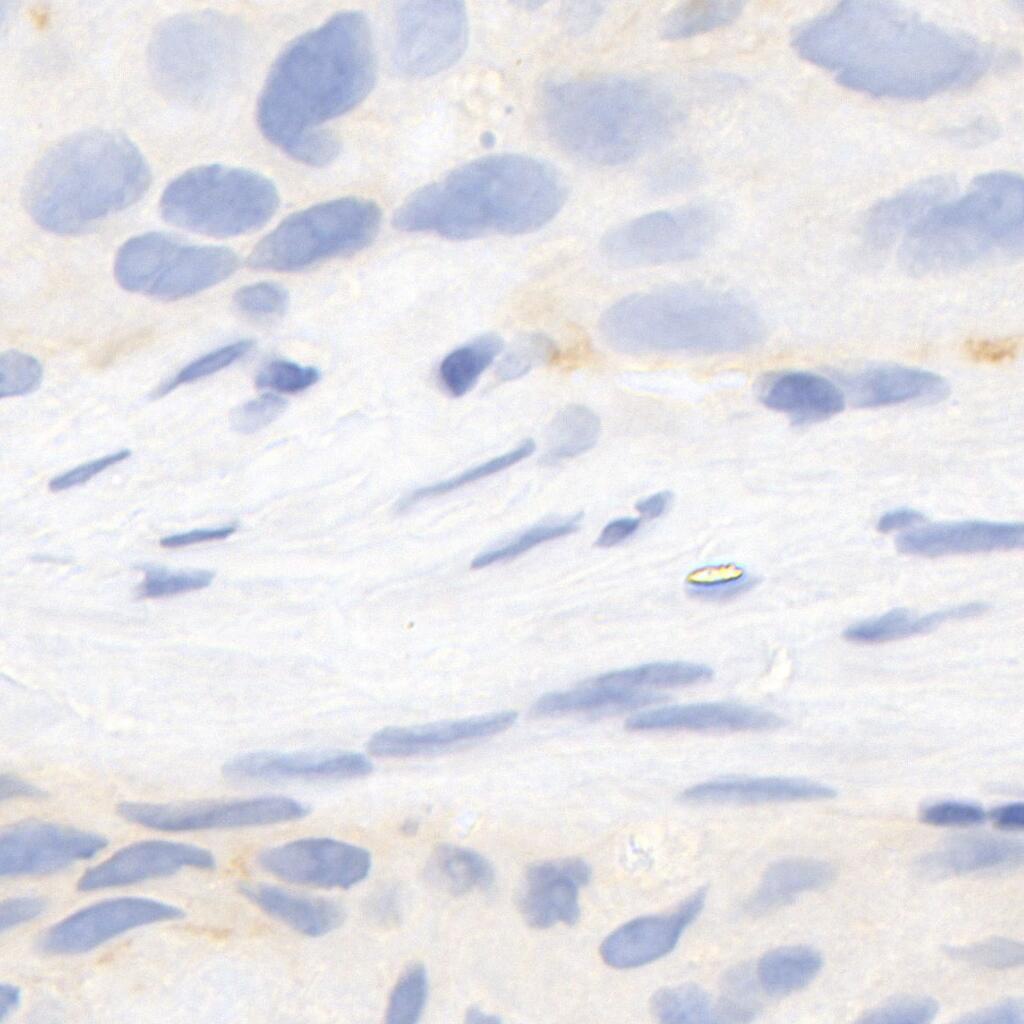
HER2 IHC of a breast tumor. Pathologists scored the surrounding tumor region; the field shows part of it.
IHC score of the tumor region: 0
Interpretation: negative